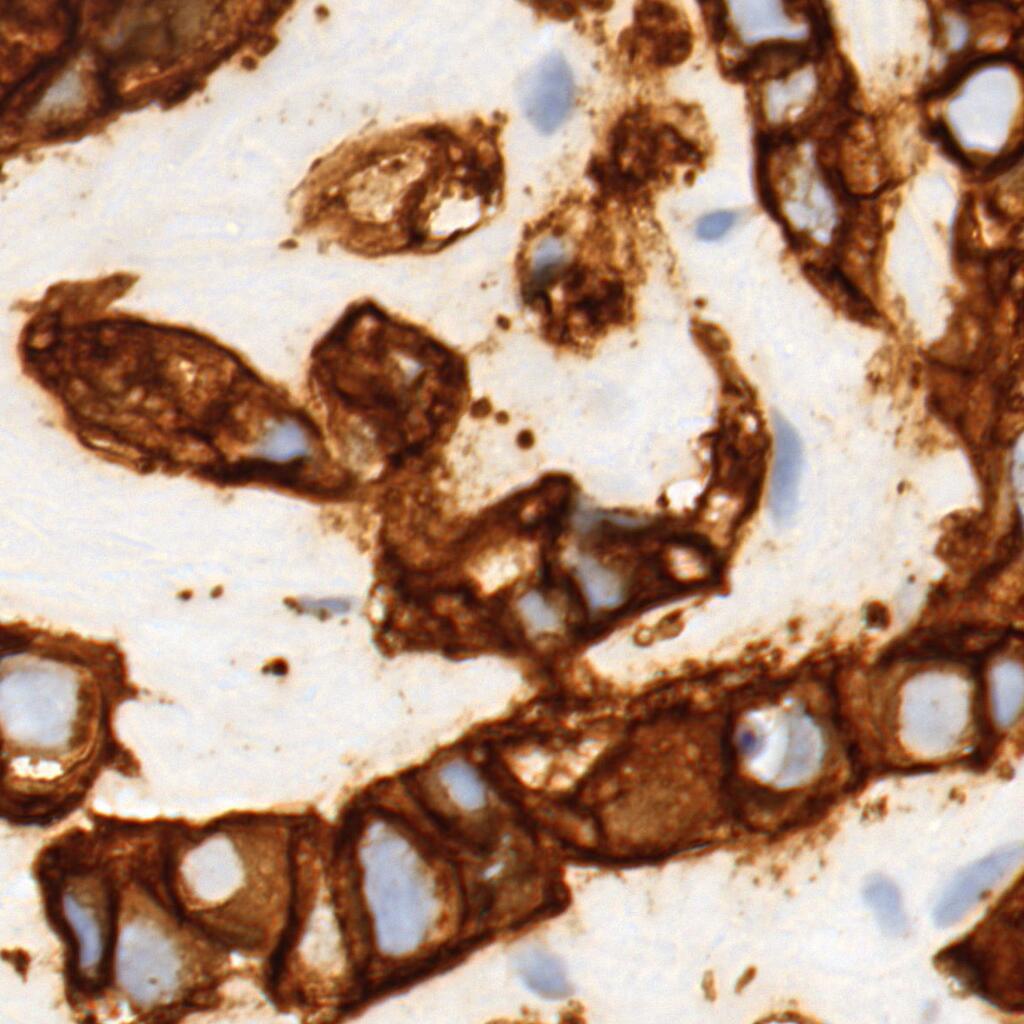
HER2 IHC of a breast tumor.
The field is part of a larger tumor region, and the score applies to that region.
{"region_her2_ihc_score": "3+", "interpretation": "positive"}